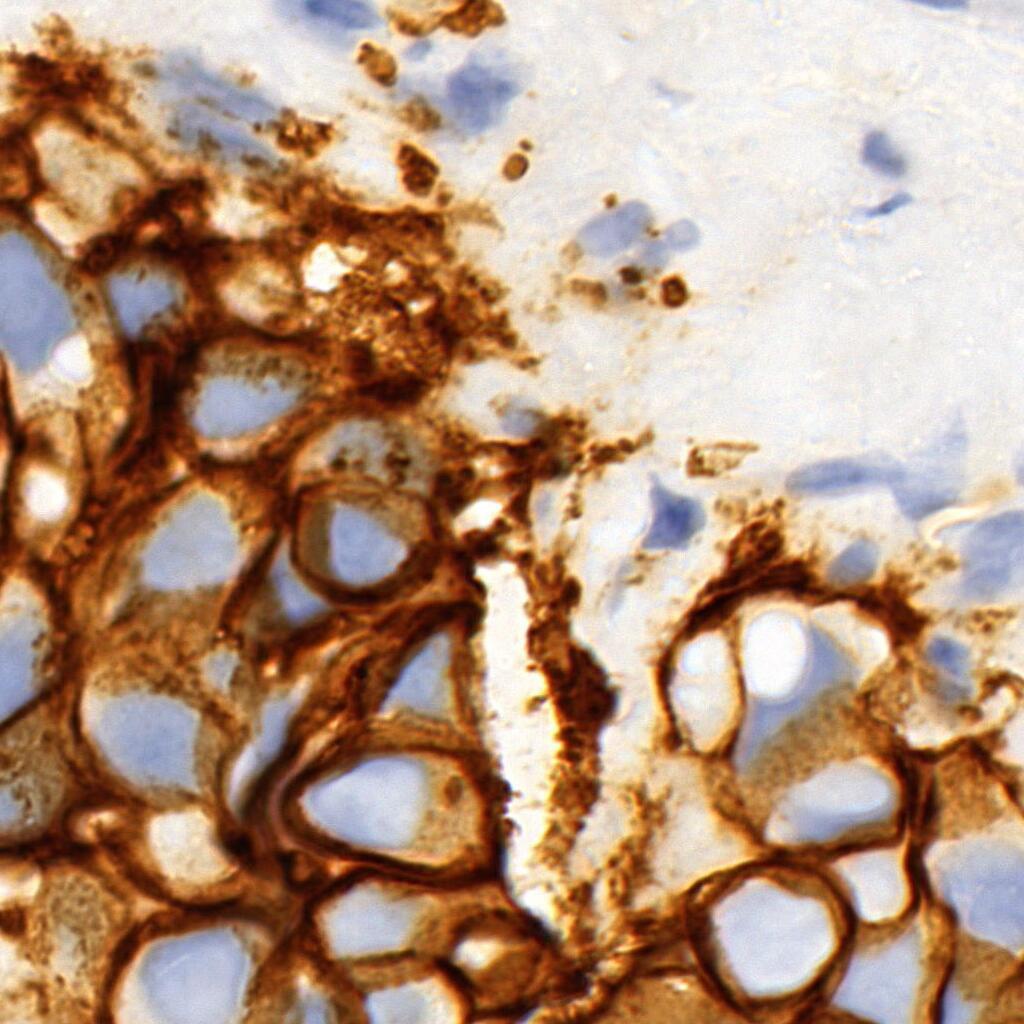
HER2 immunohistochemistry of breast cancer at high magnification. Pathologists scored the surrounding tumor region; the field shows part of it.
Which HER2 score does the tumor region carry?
The region scores 3+, which is positive.